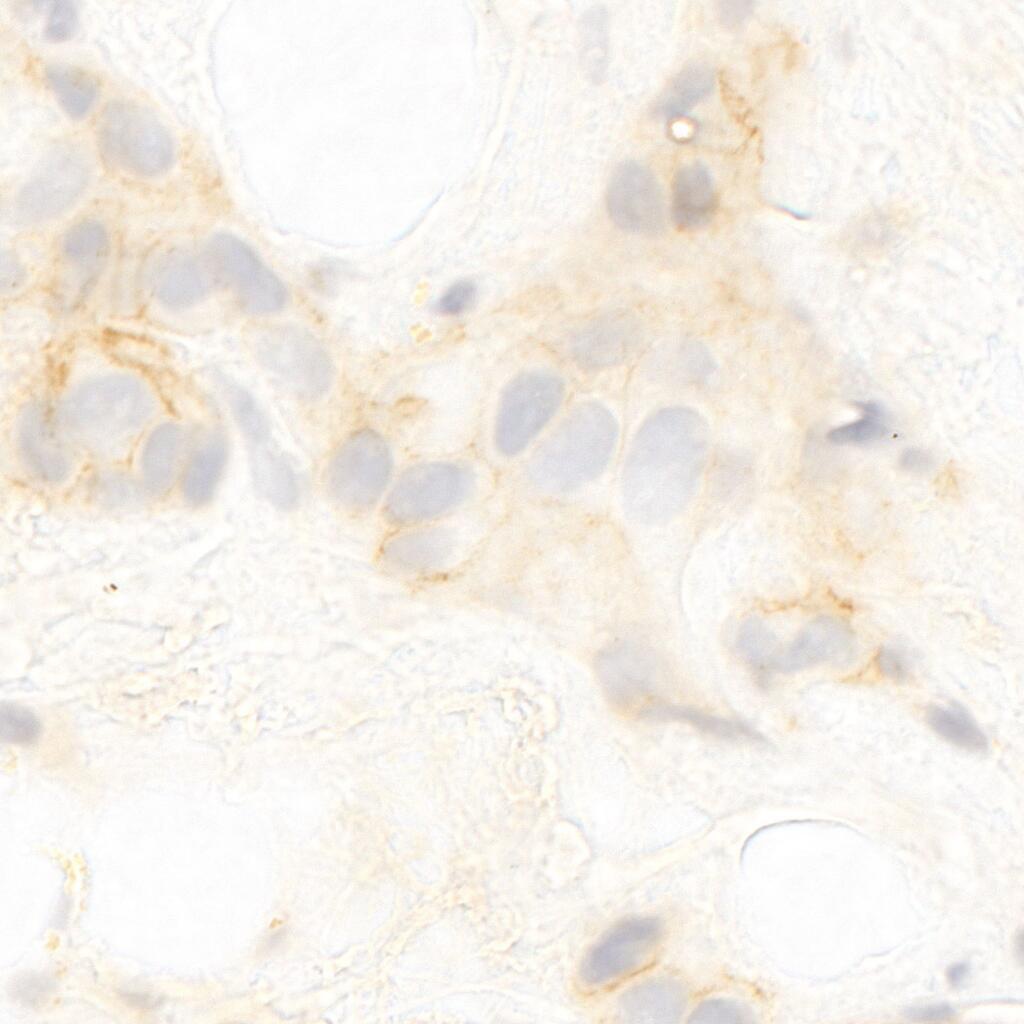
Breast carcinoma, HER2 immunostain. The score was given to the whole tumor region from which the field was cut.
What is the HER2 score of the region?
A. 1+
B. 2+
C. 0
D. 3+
A. 1+